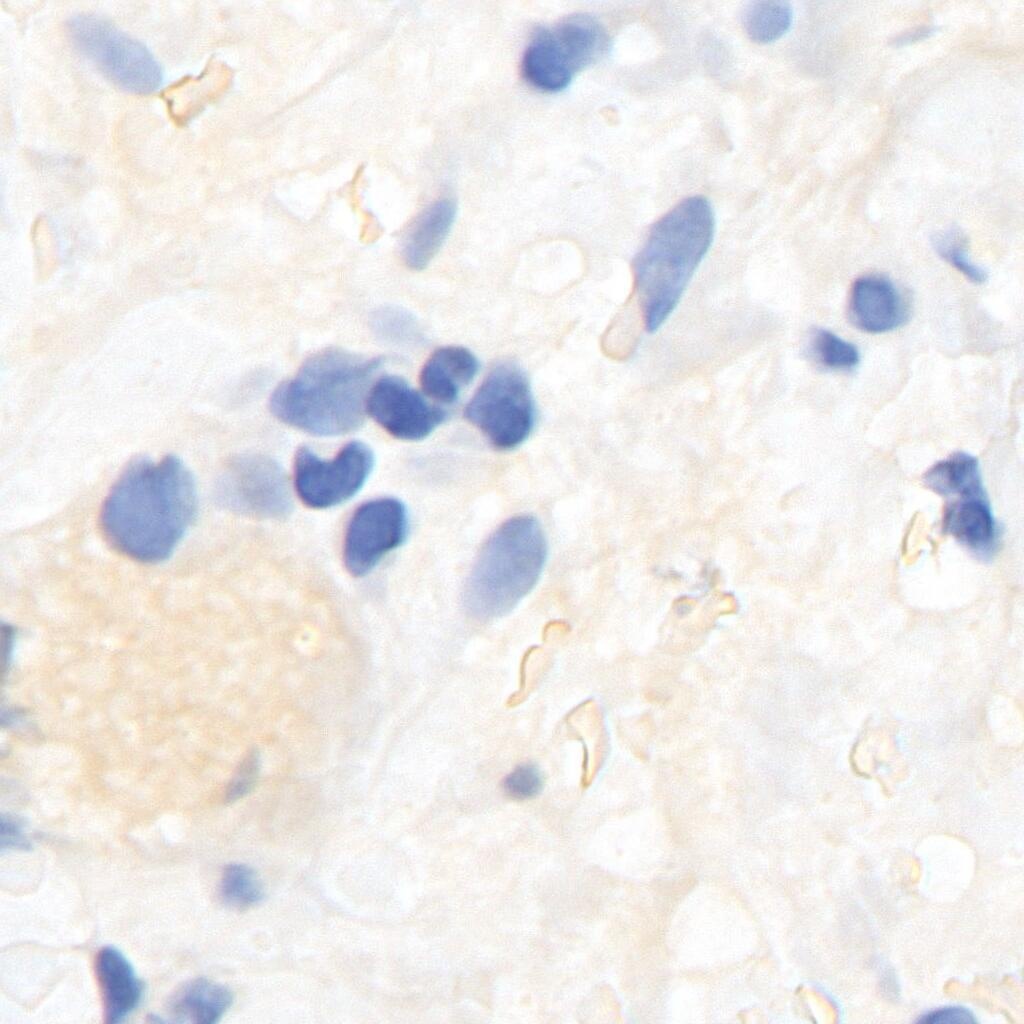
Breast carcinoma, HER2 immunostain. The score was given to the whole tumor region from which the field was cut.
{"region_her2_score": "0", "interpretation": "negative"}